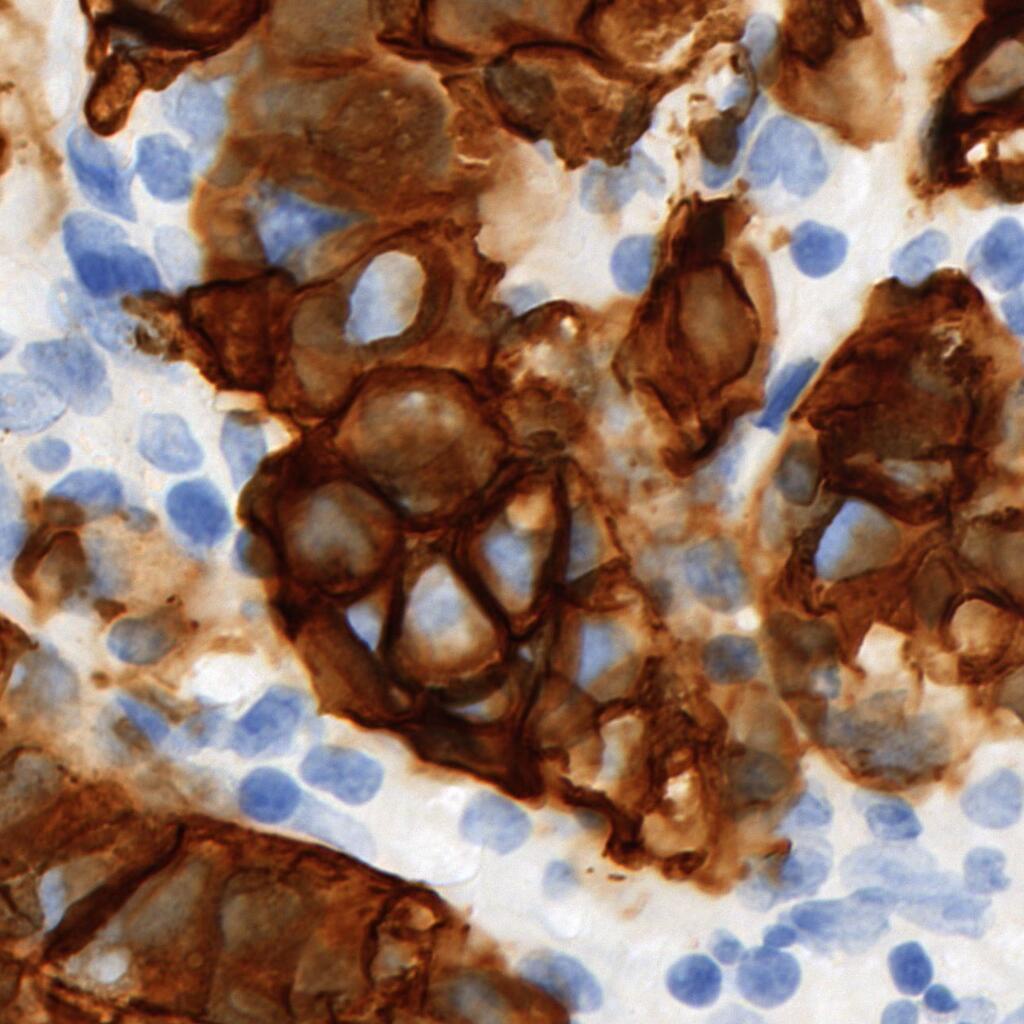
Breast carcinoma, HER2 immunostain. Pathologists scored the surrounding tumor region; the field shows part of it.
{"region_her2_score": "3+", "interpretation": "positive"}